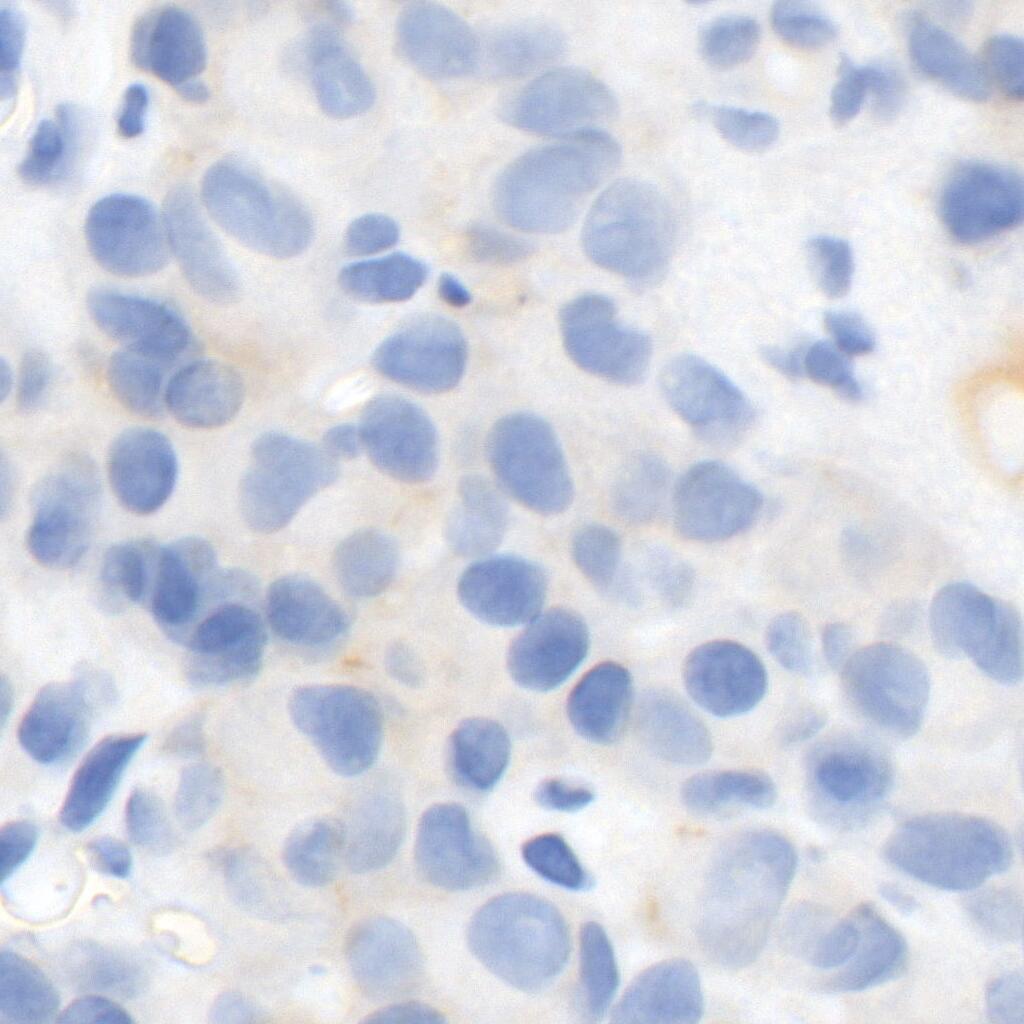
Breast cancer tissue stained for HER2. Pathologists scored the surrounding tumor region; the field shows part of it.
Region's HER2 IHC score: 0
Interpretation: negative